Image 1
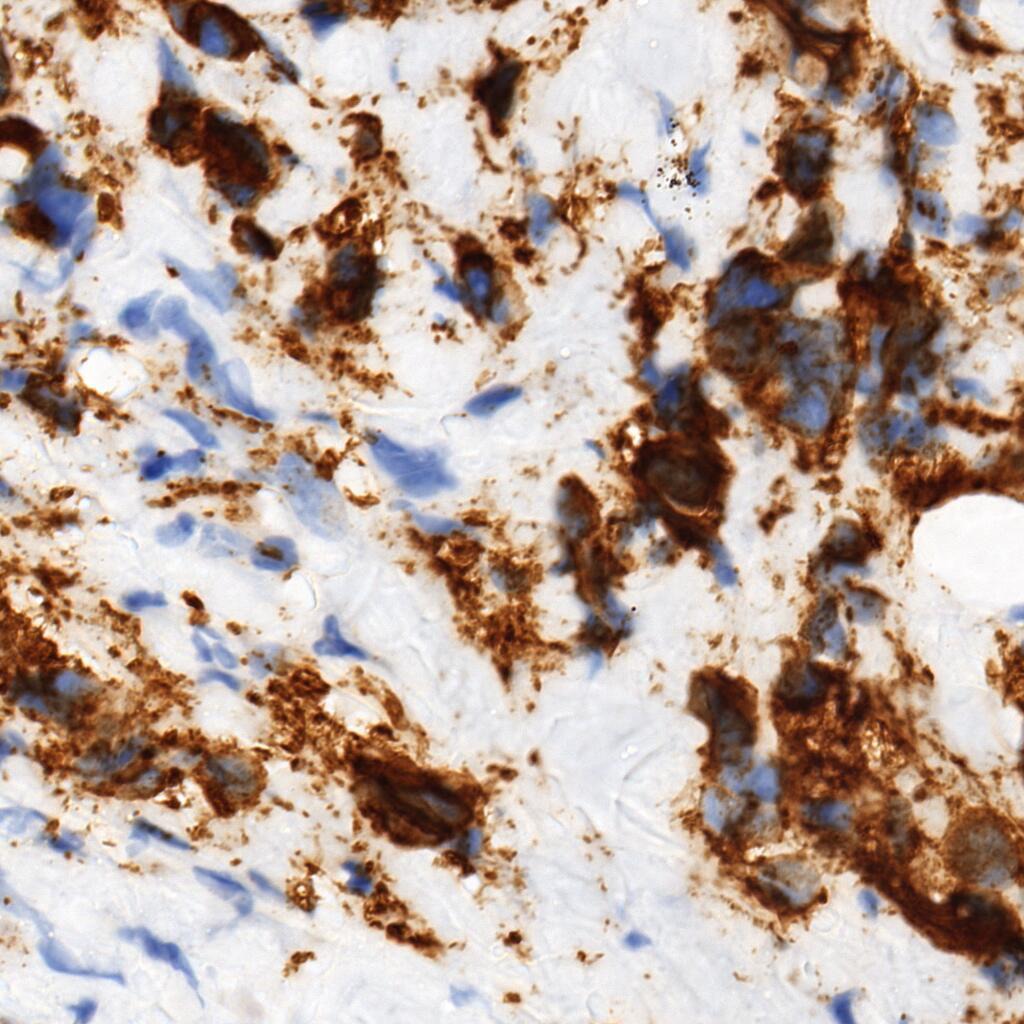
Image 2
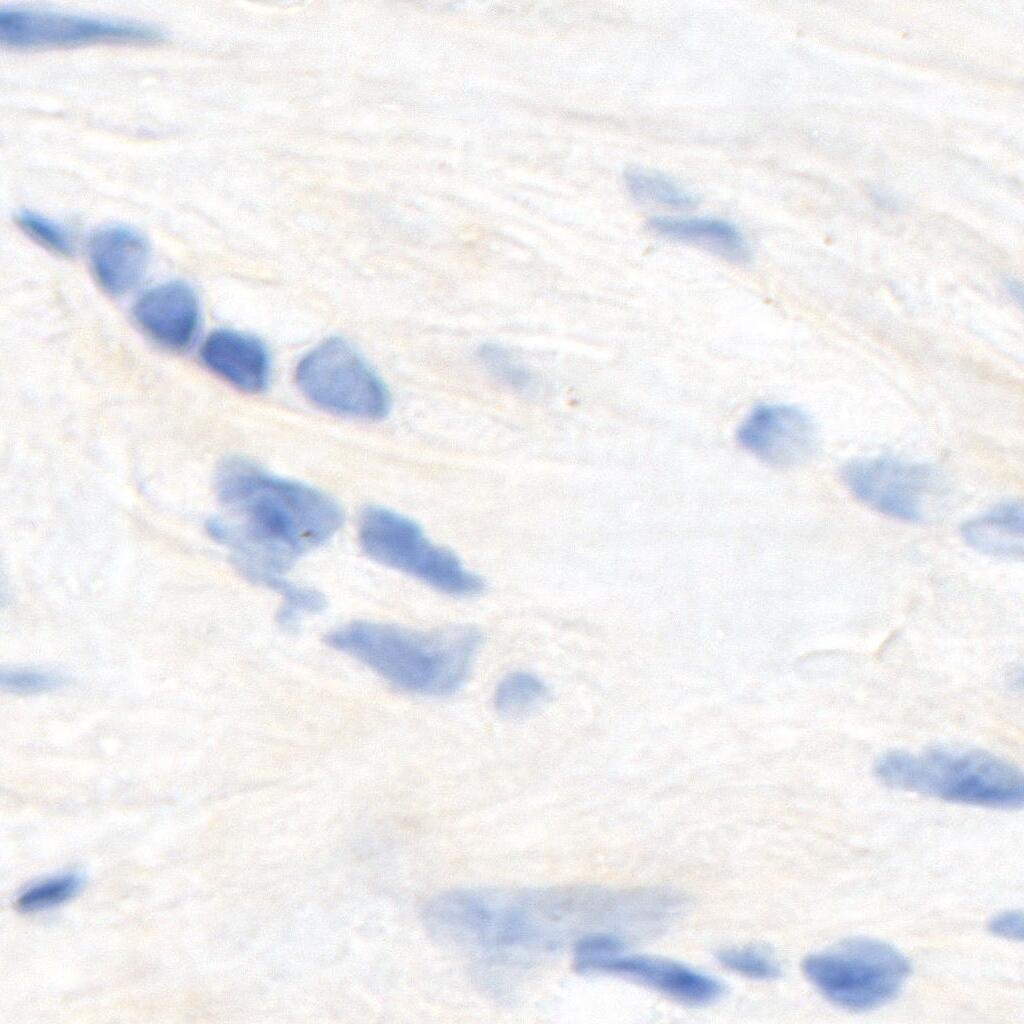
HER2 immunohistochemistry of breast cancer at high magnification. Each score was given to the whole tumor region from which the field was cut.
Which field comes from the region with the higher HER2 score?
The region of Image 1 (3+) scores higher than the region of Image 2 (0).
Image 1: positive.
Image 2: negative.